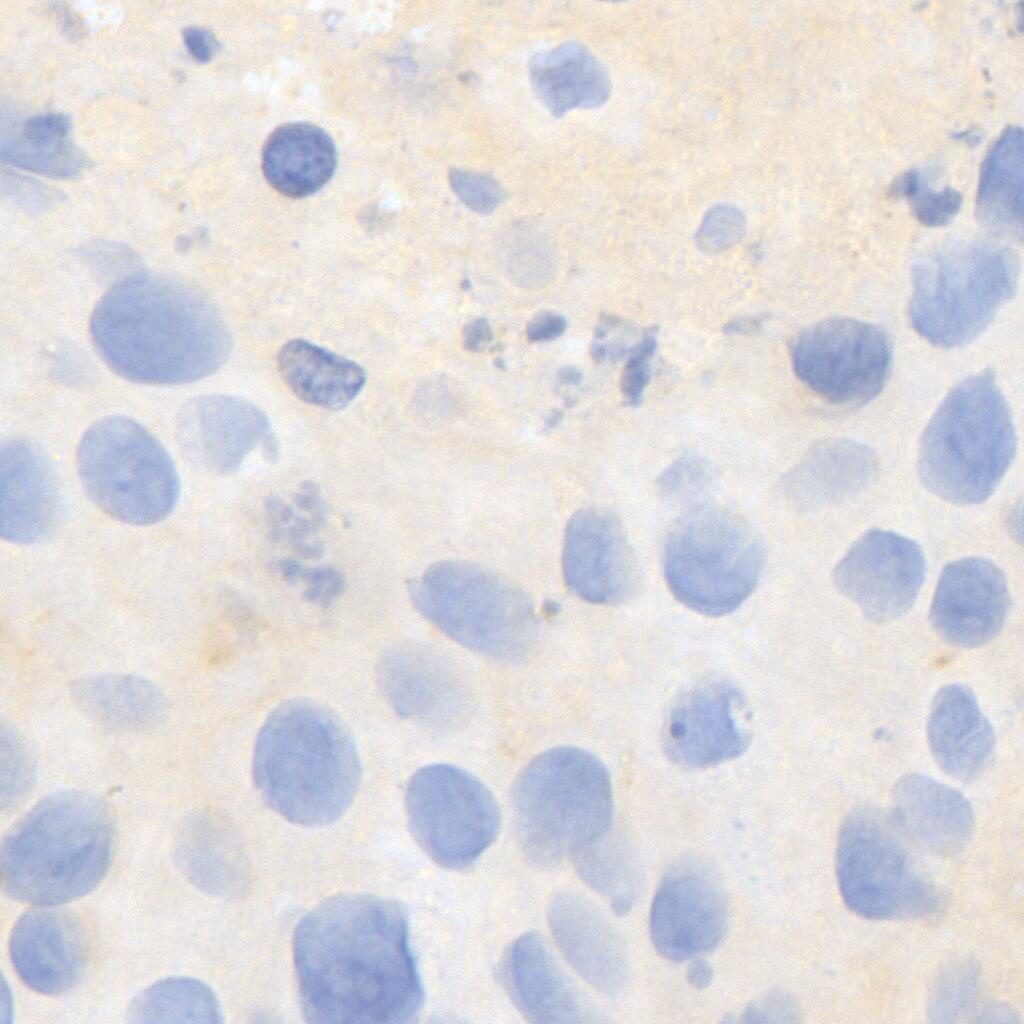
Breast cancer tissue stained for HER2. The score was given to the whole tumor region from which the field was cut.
Region's HER2 IHC score: 0 (negative).